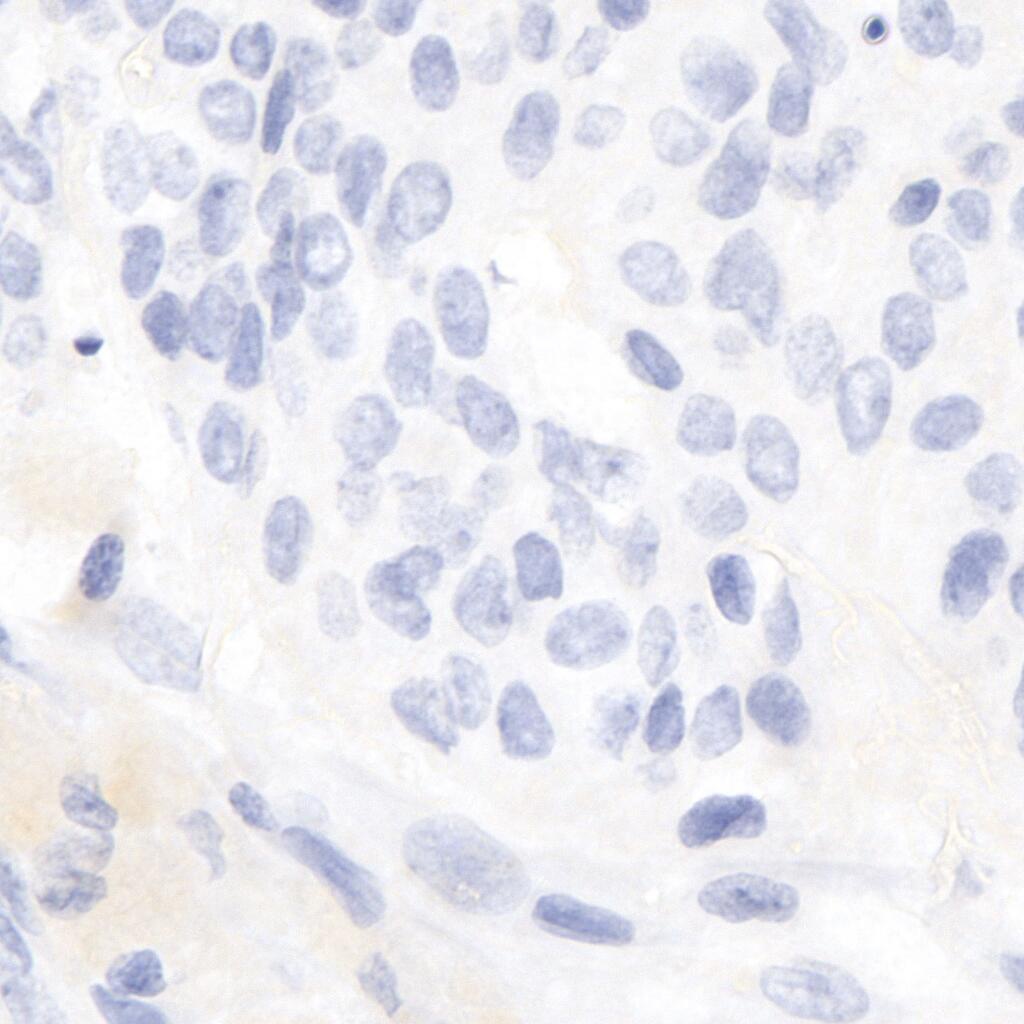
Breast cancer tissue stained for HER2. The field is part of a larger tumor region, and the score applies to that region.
Region's HER2 IHC score: 0
Interpretation: negative